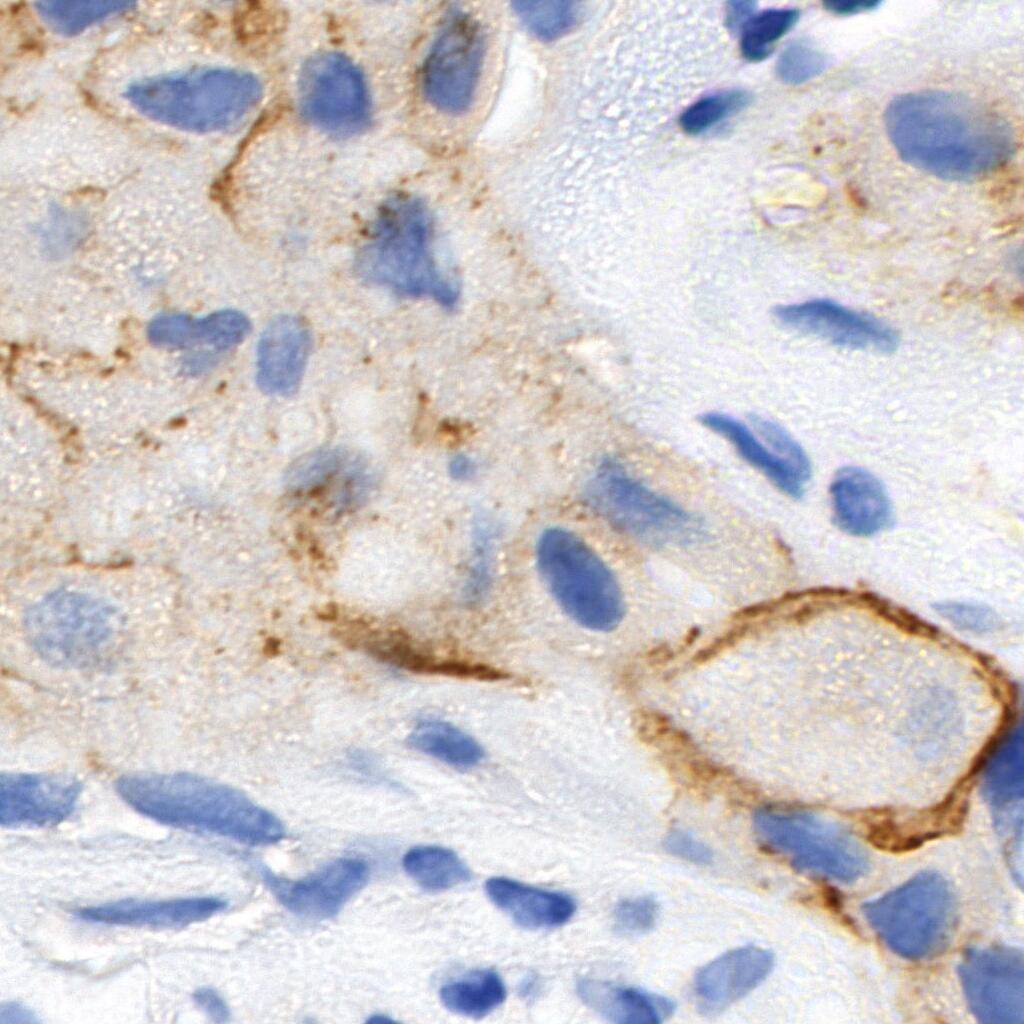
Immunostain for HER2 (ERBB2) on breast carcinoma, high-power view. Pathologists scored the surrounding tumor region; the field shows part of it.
Region's HER2 IHC score: 2+, equivocal. This score means weak to moderate complete membrane staining in more than 10% of tumor cells.